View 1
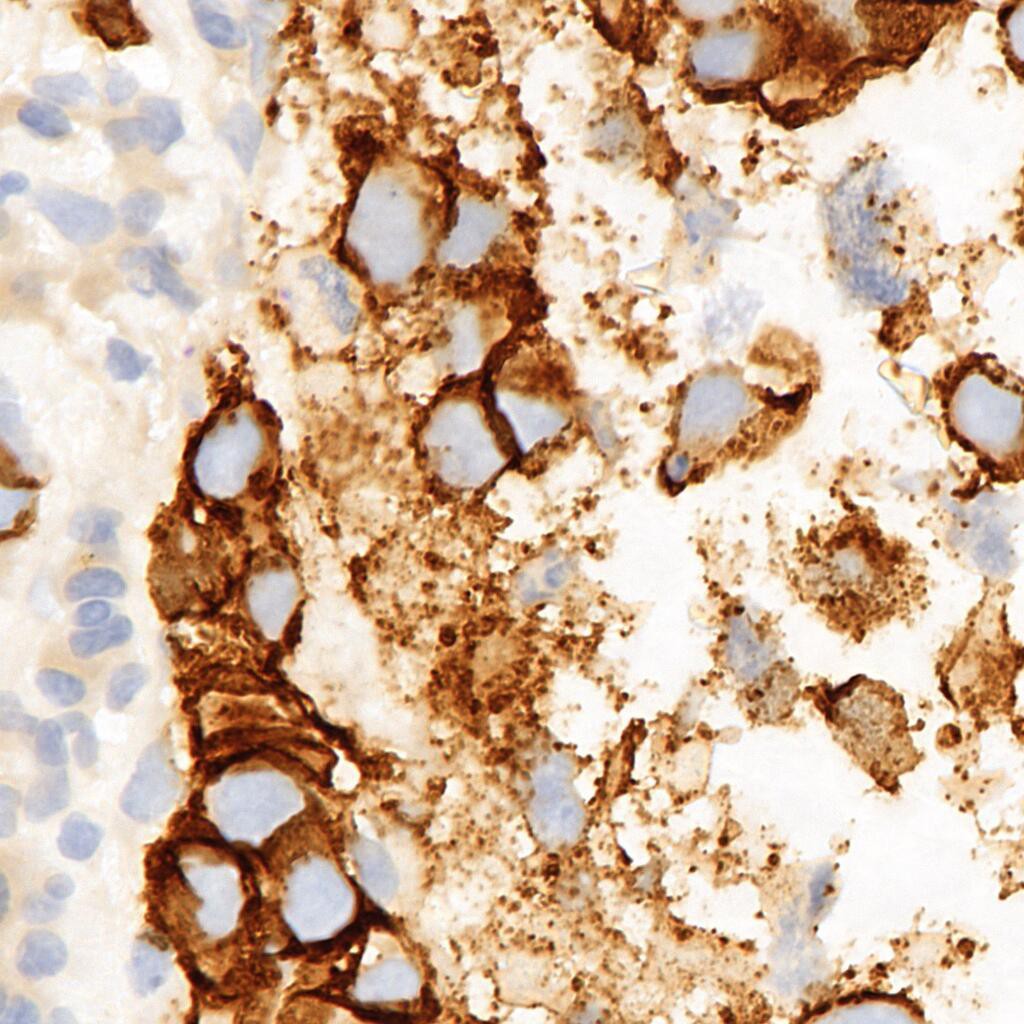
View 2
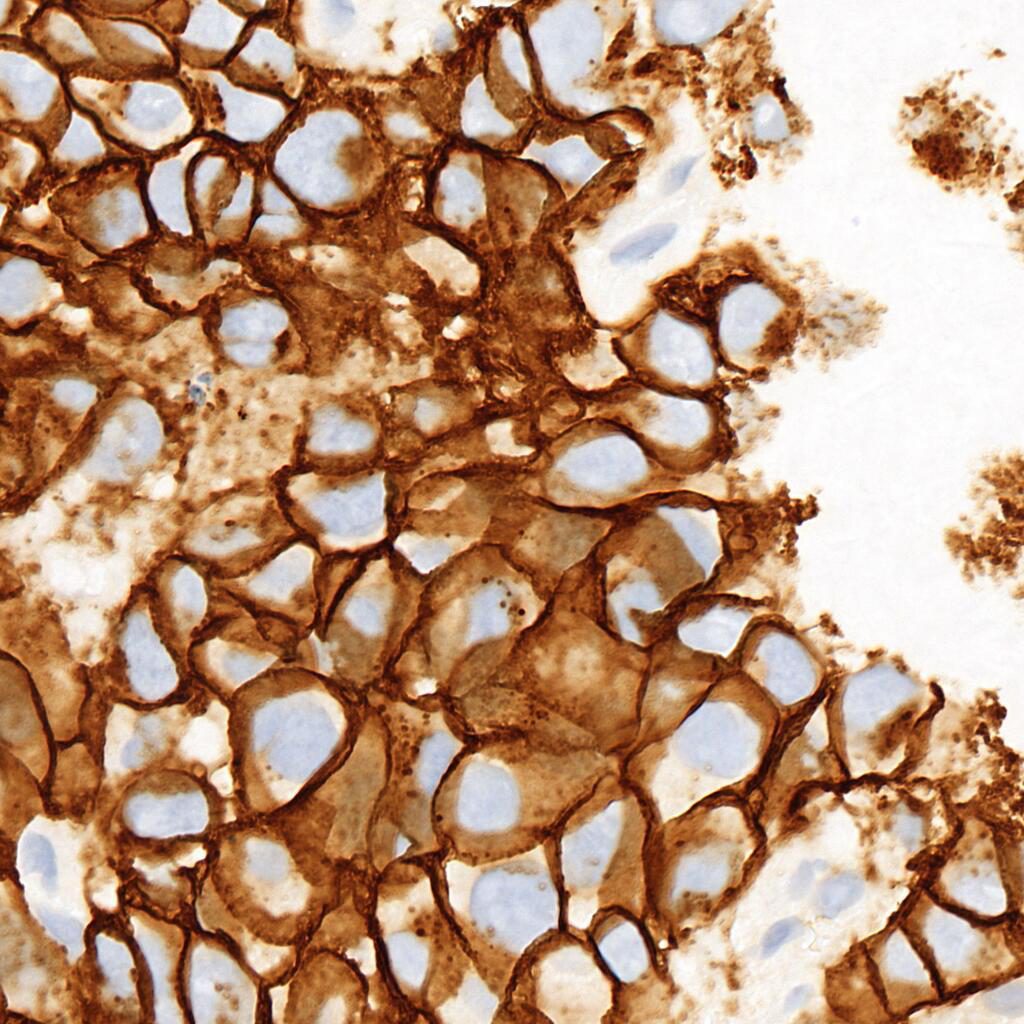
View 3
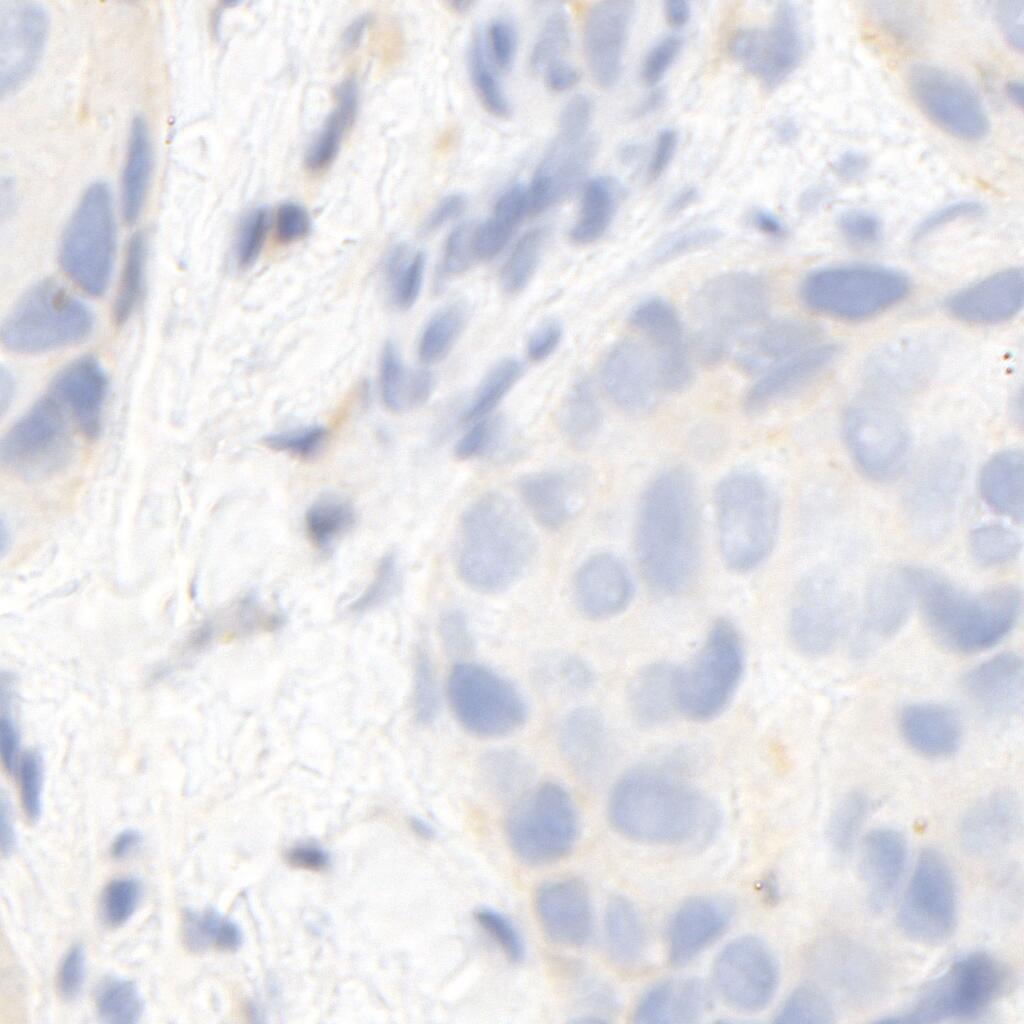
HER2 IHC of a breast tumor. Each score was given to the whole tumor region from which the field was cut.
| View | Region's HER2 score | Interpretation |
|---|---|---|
| 1 | 3+ | positive |
| 2 | 3+ | positive |
| 3 | 0 | negative |